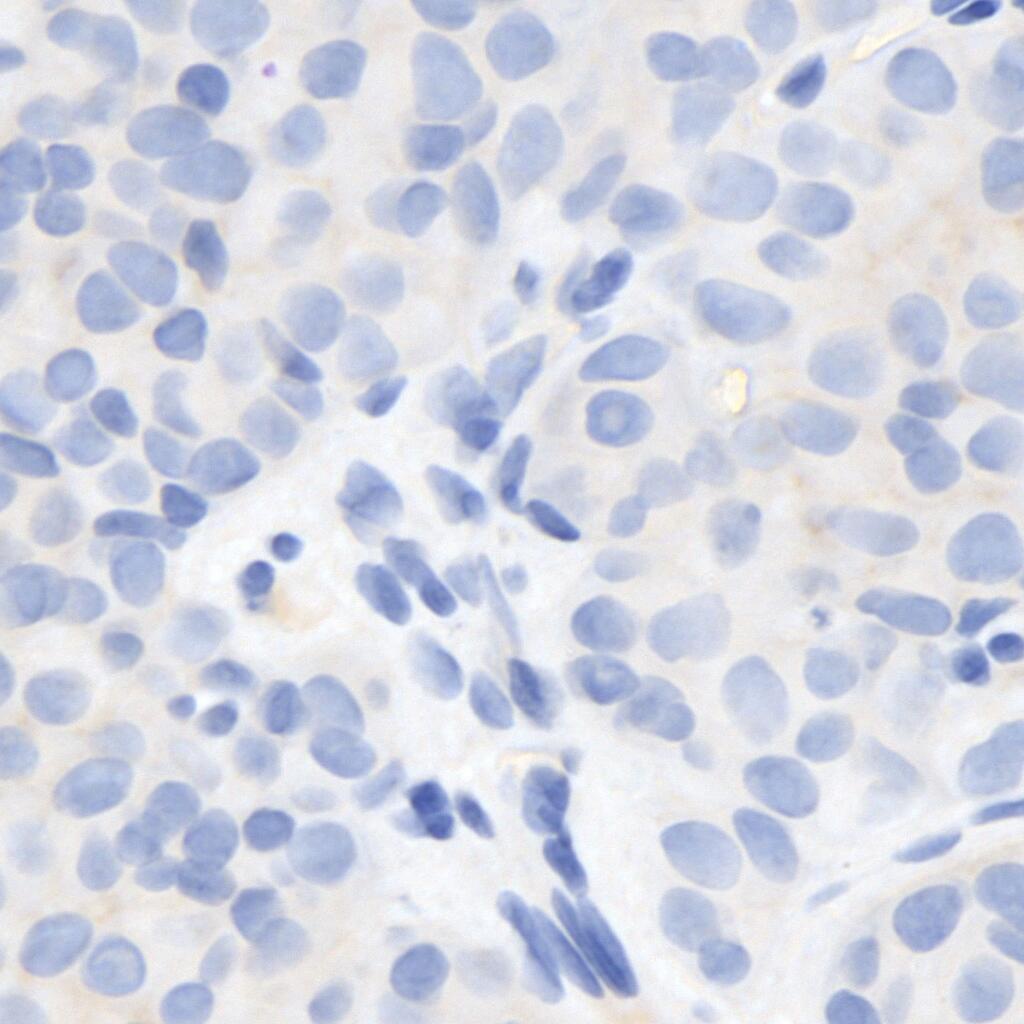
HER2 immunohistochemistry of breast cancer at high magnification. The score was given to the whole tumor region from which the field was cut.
Region's HER2 IHC score: 0
Interpretation: negative